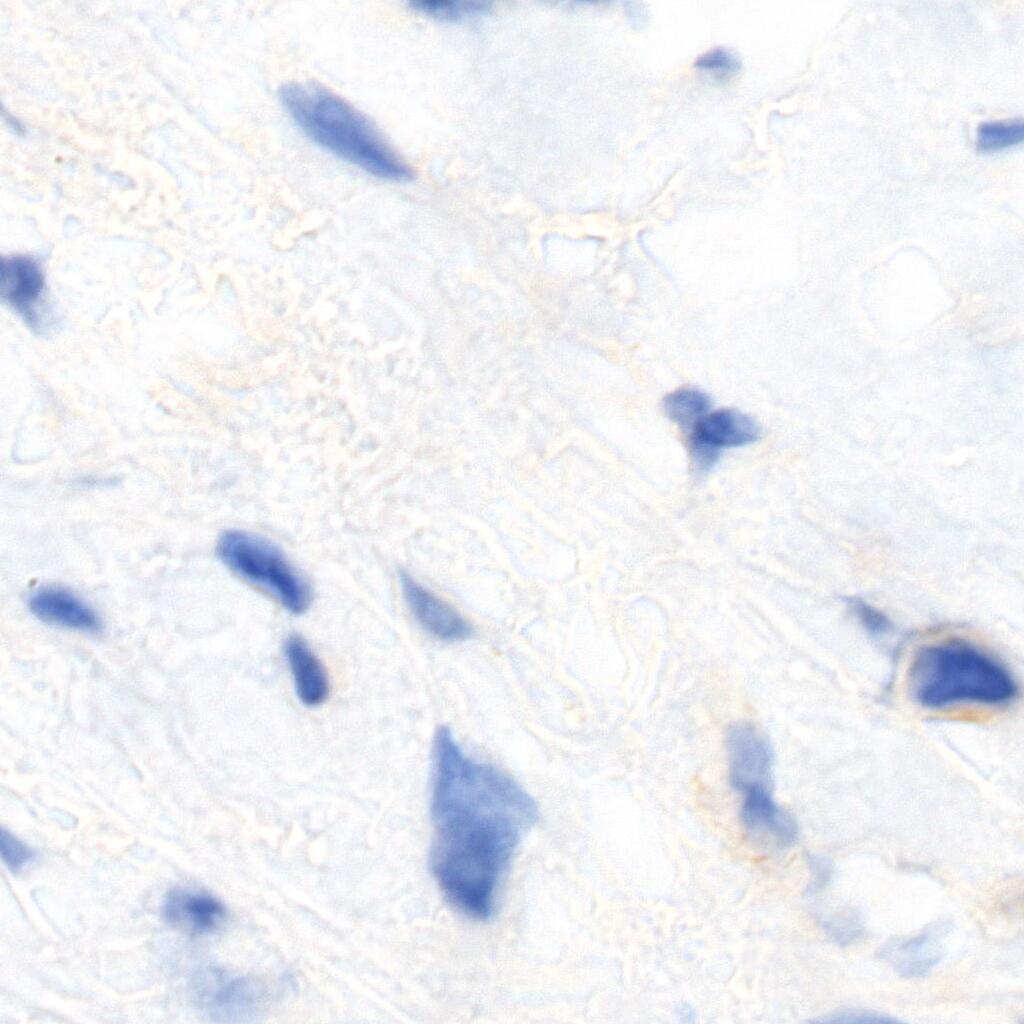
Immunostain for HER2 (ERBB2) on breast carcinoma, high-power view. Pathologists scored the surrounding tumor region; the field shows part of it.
IHC score of the tumor region: 0
Interpretation: negative